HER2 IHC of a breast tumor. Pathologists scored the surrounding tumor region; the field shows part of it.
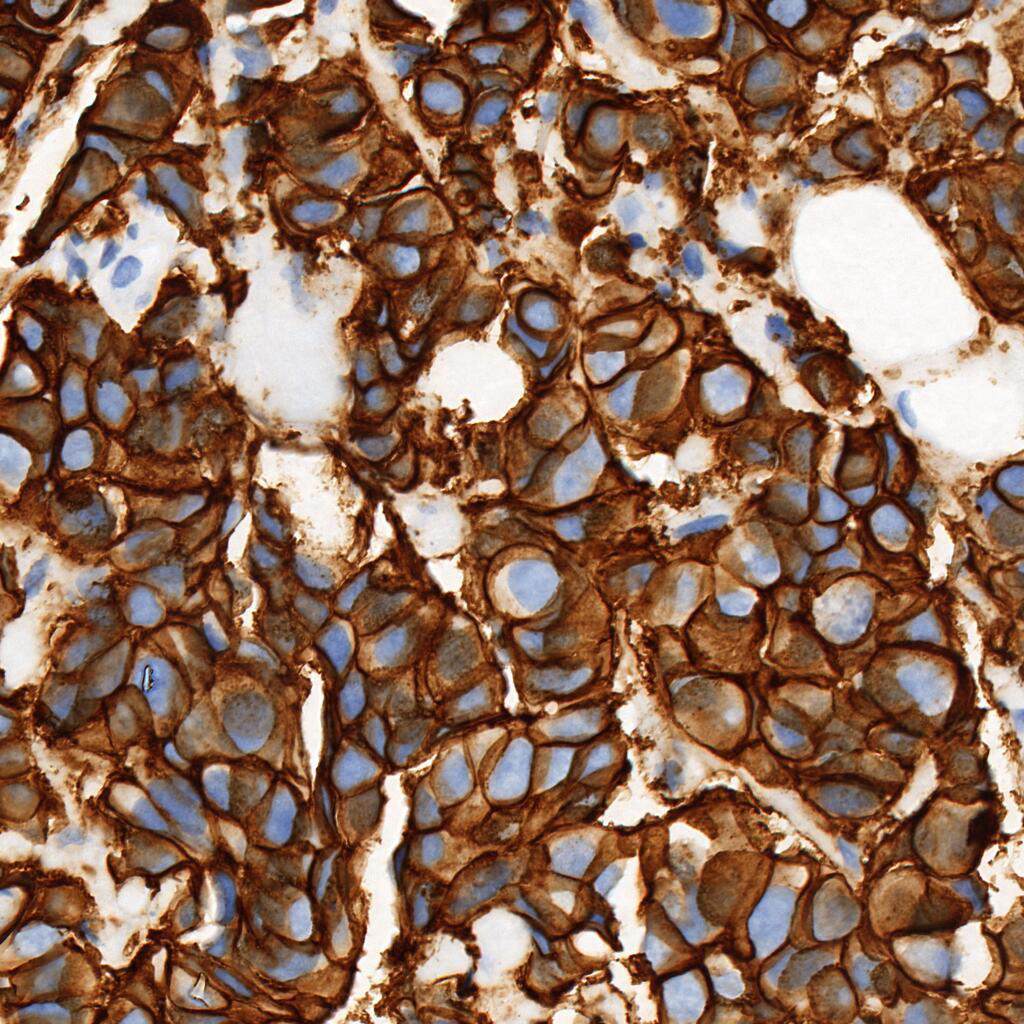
HER2 score of the region: 3+
Interpretation: positive